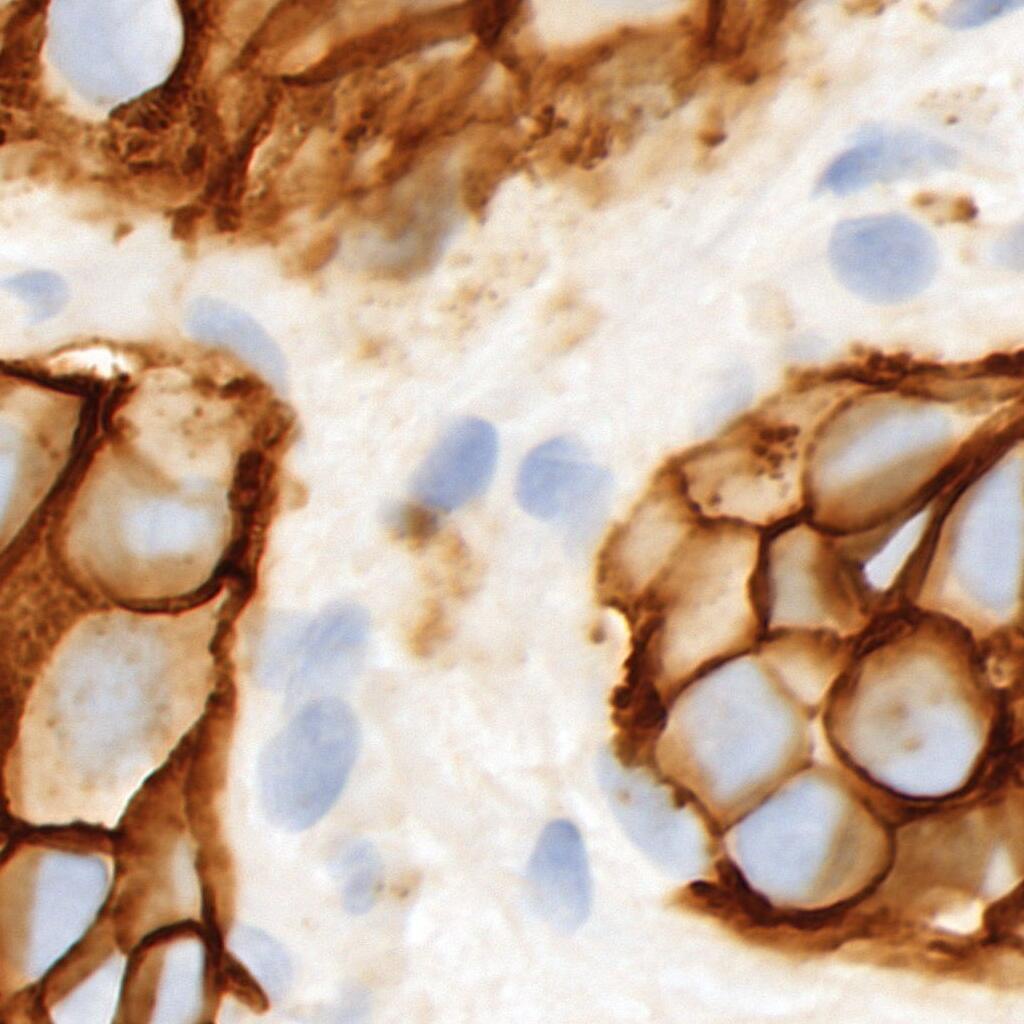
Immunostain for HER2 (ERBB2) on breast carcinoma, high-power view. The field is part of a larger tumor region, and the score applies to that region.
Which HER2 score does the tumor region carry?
The region is positive for HER2 by immunohistochemistry (score 3+).